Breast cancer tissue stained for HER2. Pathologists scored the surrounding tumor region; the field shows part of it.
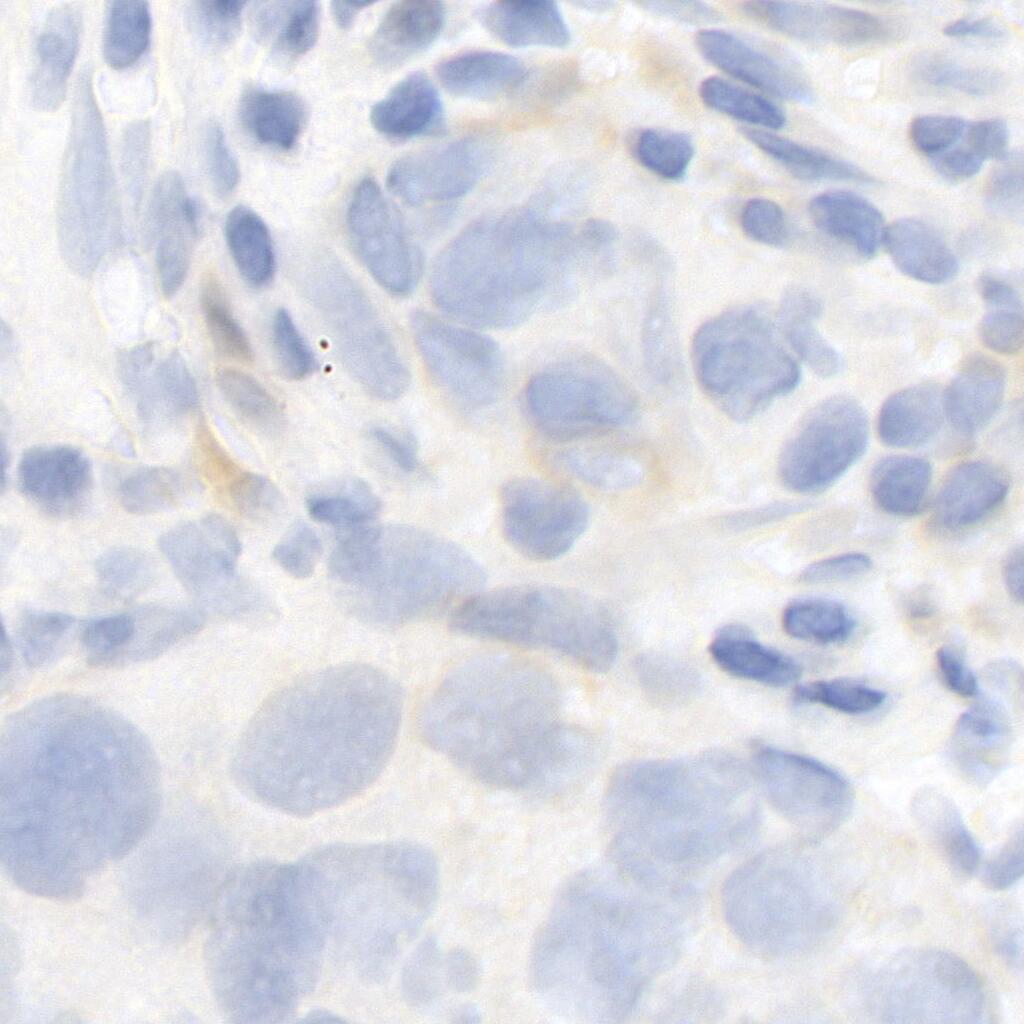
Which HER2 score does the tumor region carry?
IHC score of the tumor region: 0 (negative).